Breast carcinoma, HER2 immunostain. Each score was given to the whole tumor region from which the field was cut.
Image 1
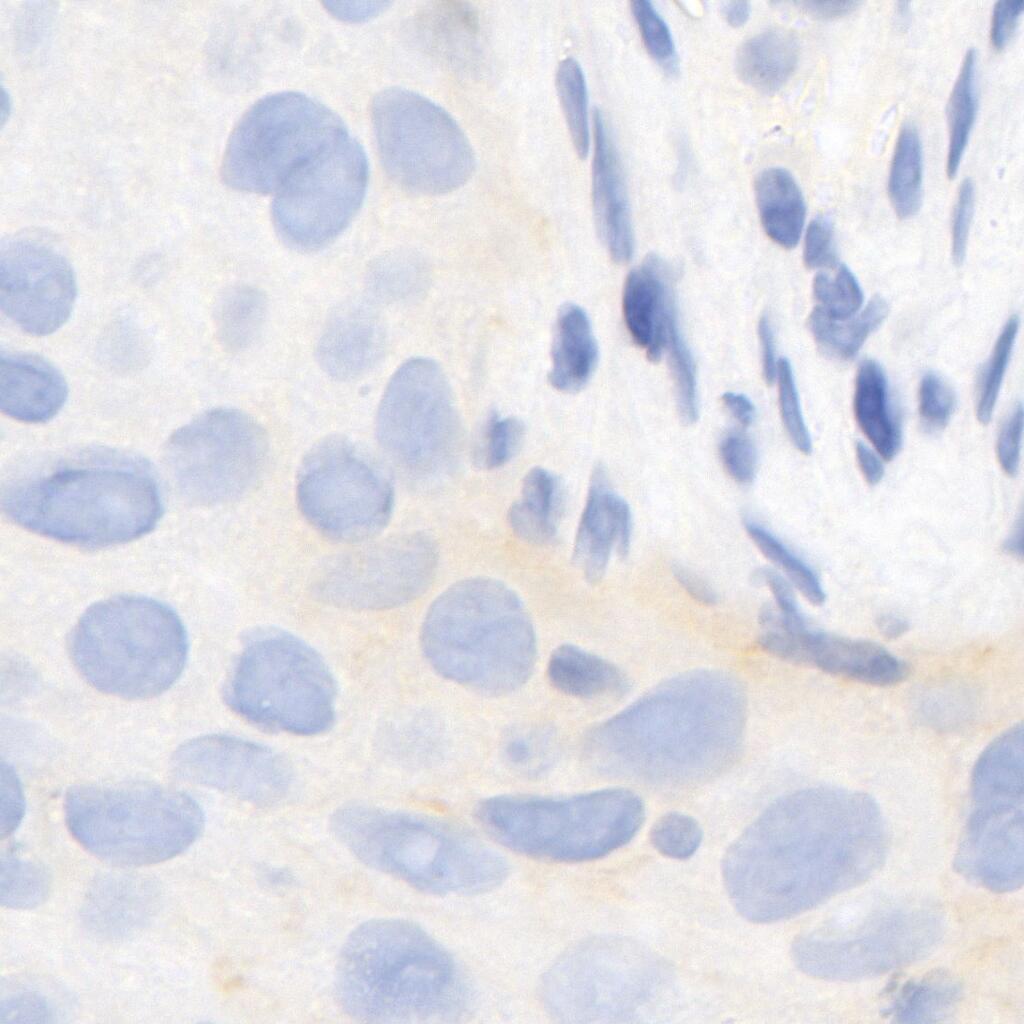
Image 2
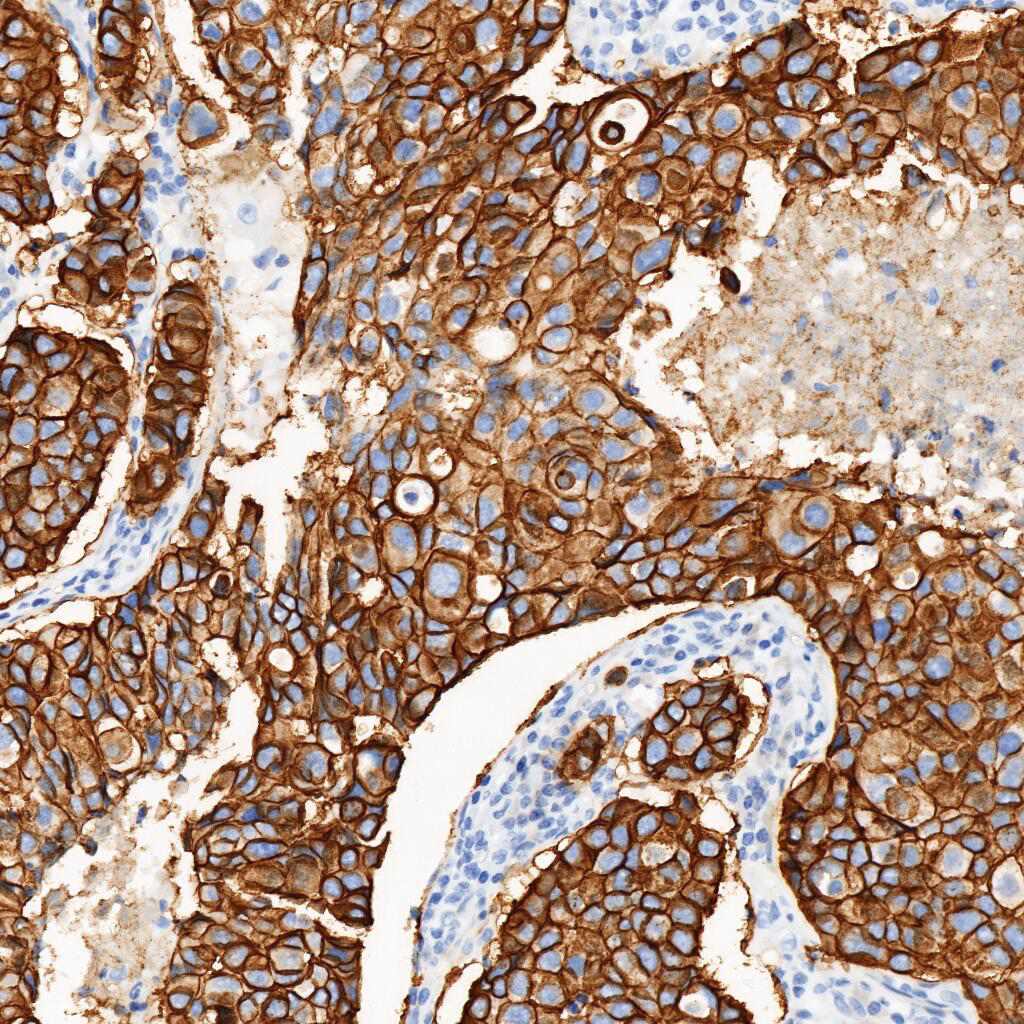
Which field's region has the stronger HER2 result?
The region of Image 2 (3+) scores higher than the region of Image 1 (0).
Image 1: negative.
Image 2: positive.